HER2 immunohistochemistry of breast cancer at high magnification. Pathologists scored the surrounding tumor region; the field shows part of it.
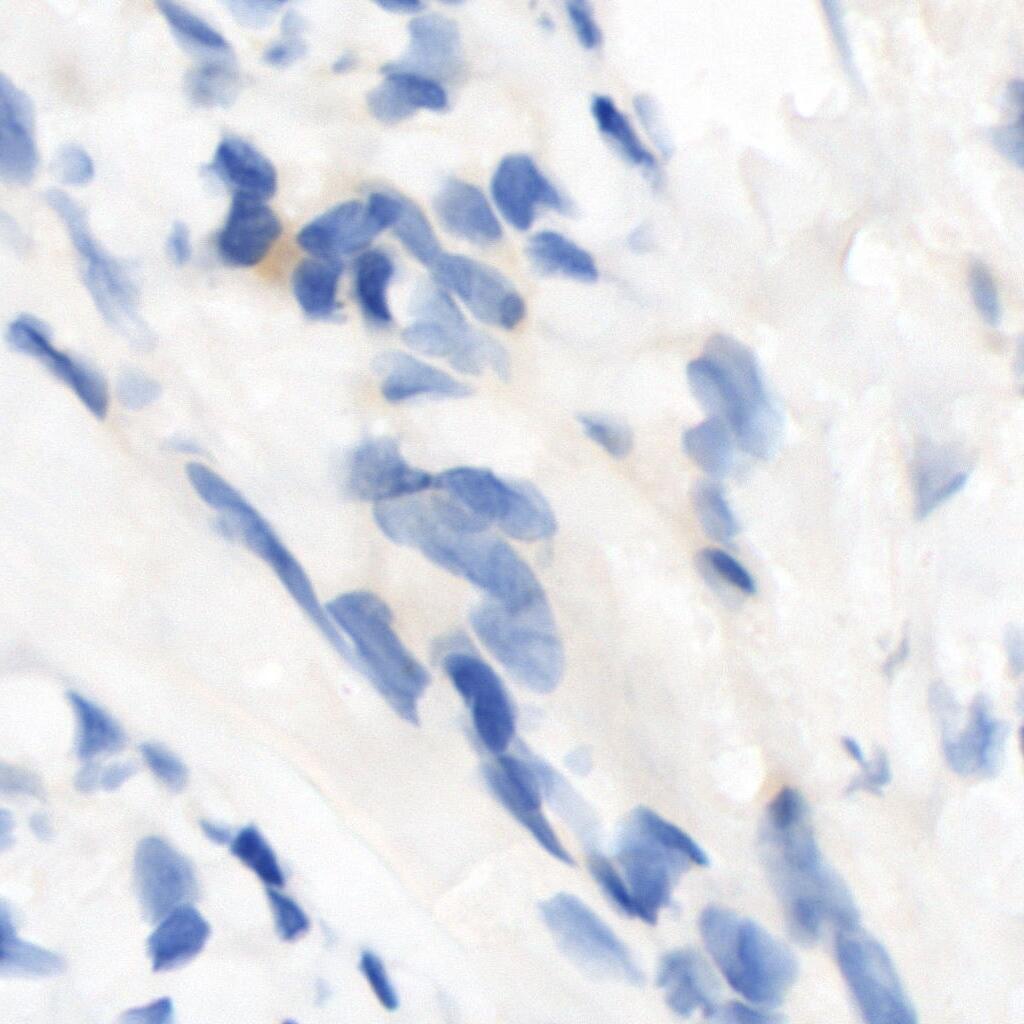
HER2 score of the region: 0
Interpretation: negative